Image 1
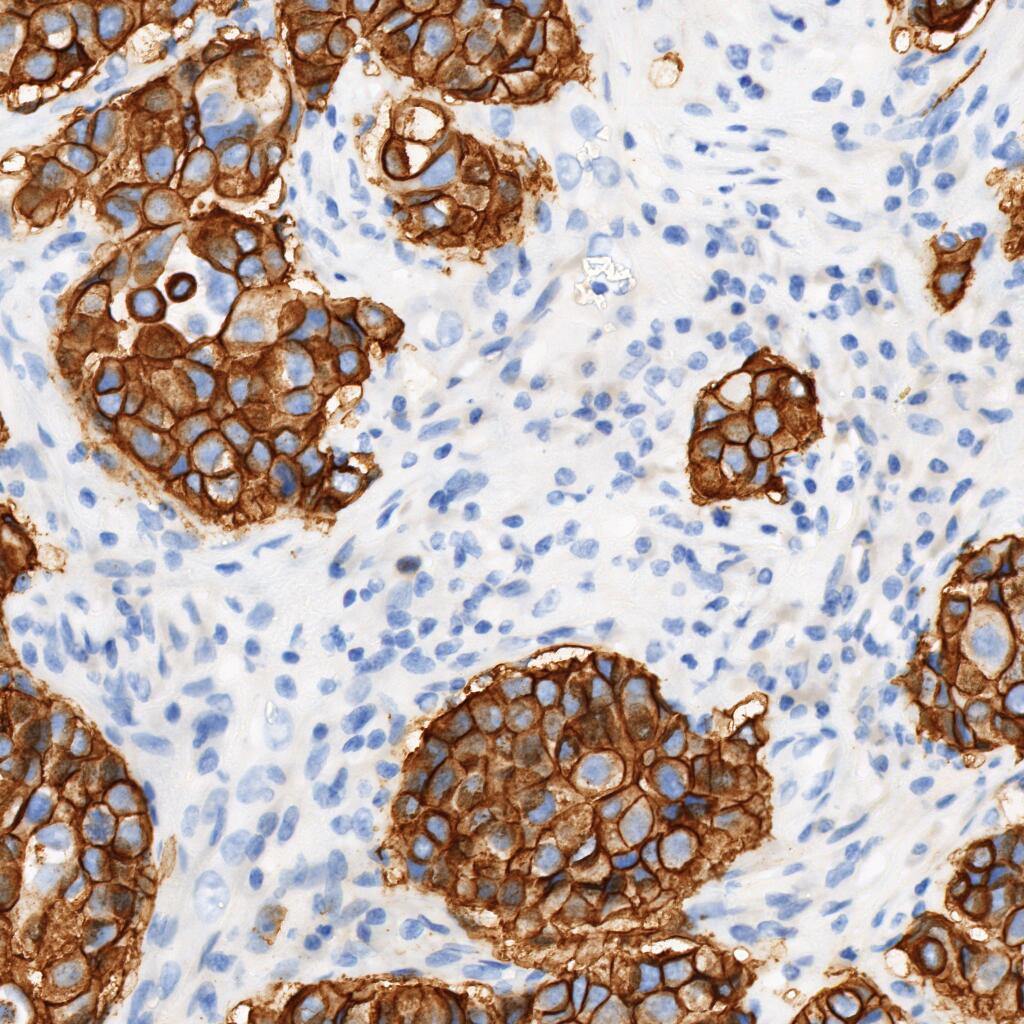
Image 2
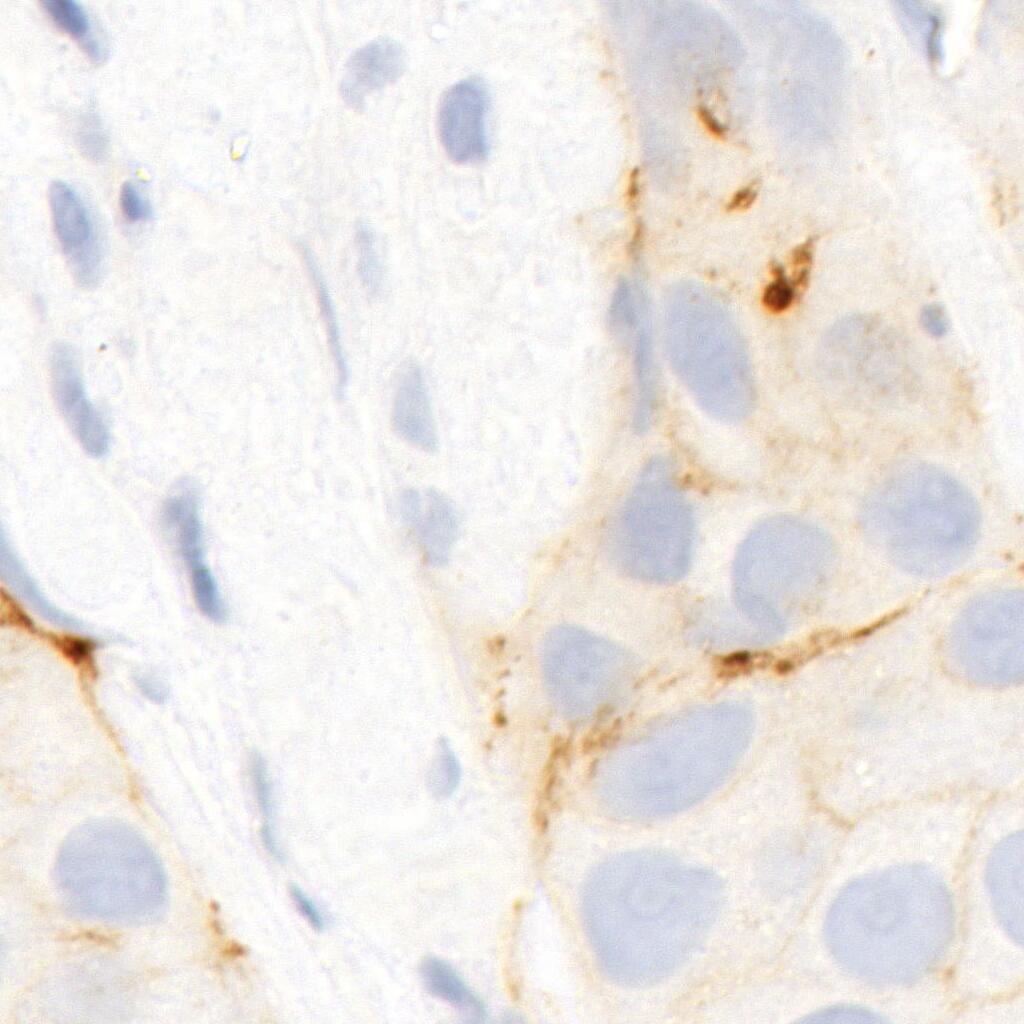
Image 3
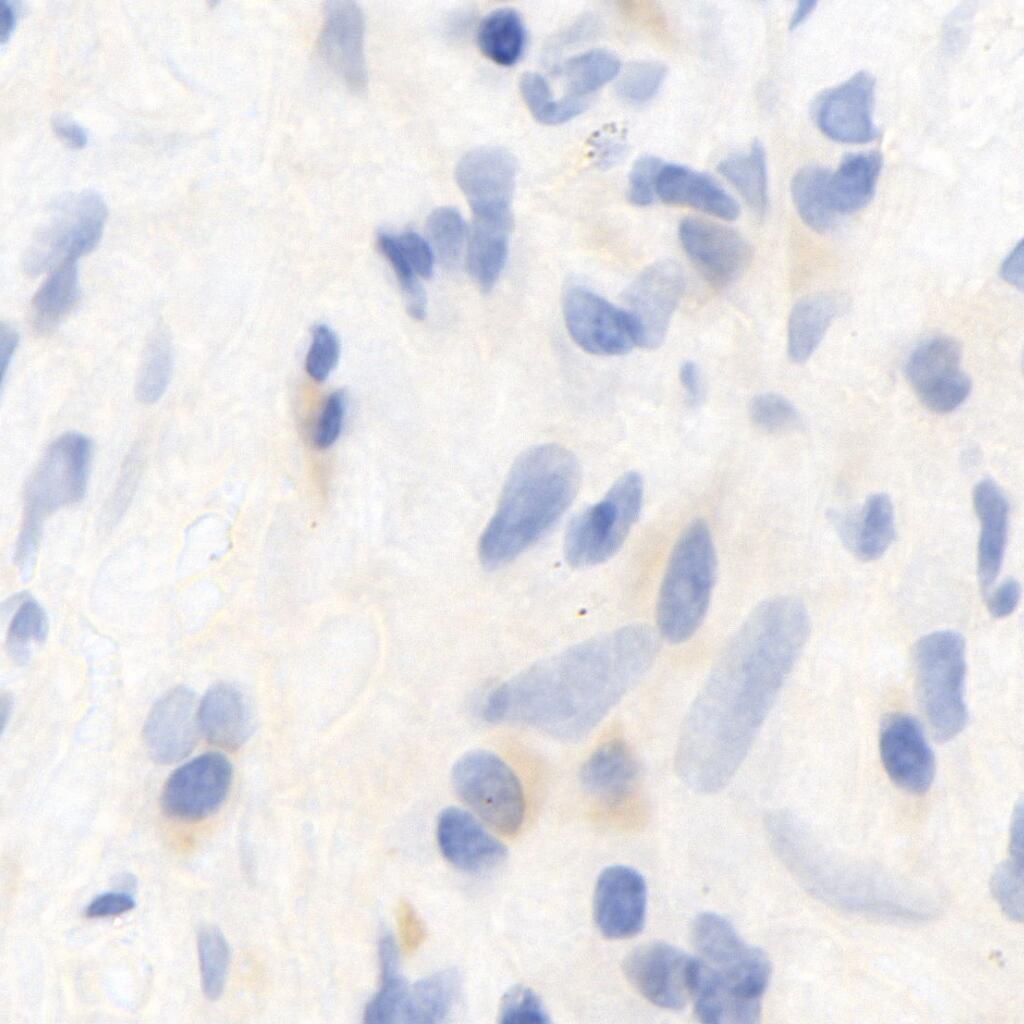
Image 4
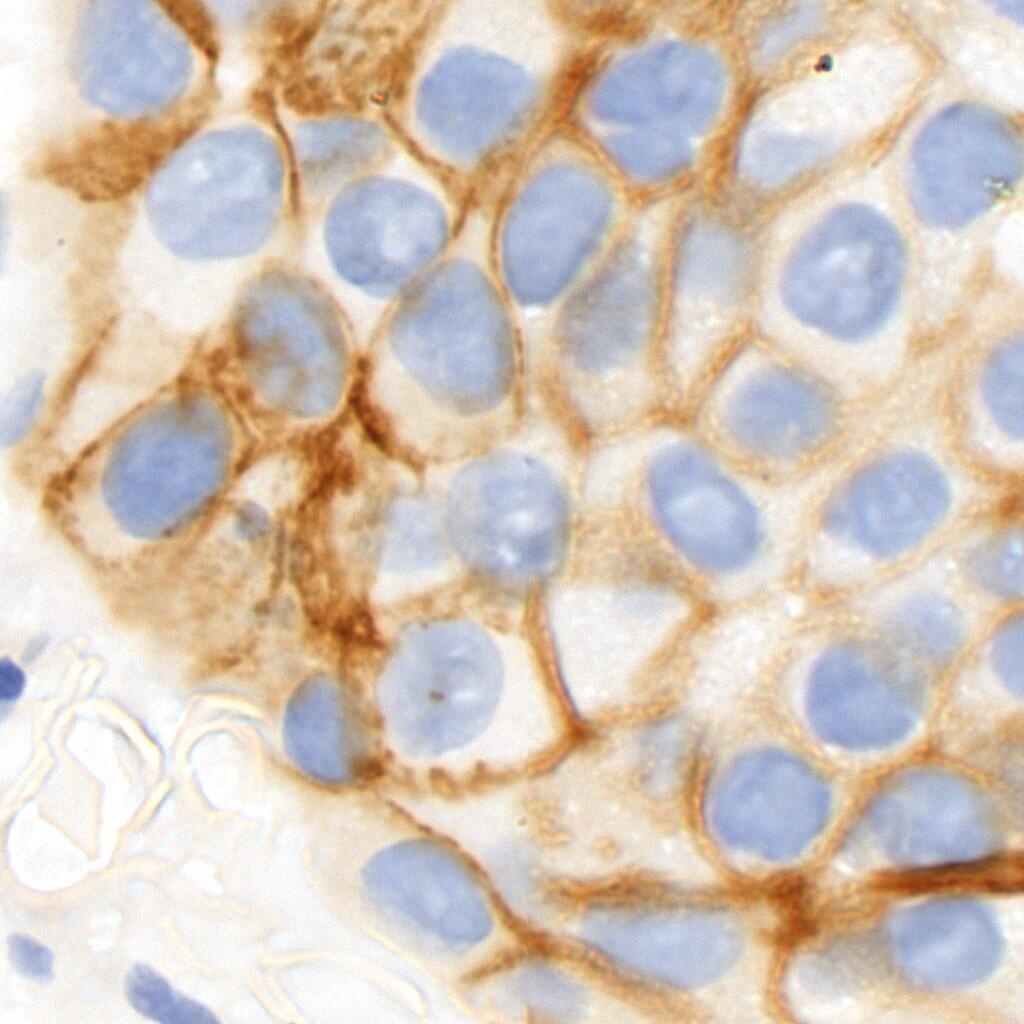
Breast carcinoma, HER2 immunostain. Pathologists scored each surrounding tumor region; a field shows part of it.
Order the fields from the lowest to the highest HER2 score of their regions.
Image 3 (0), Image 2 (1+), Image 4 (2+), Image 1 (3+).
Image 1: positive.
Image 2: negative.
Image 3: negative.
Image 4: equivocal.